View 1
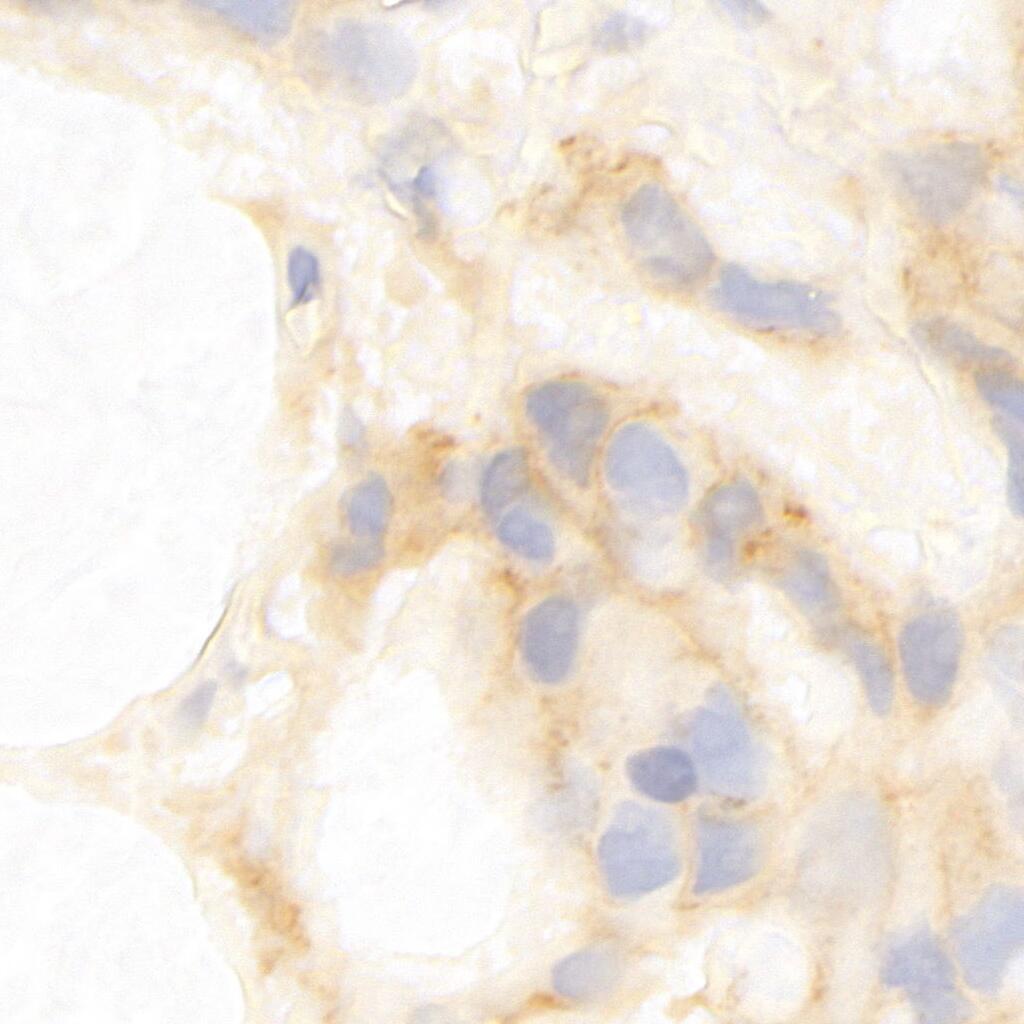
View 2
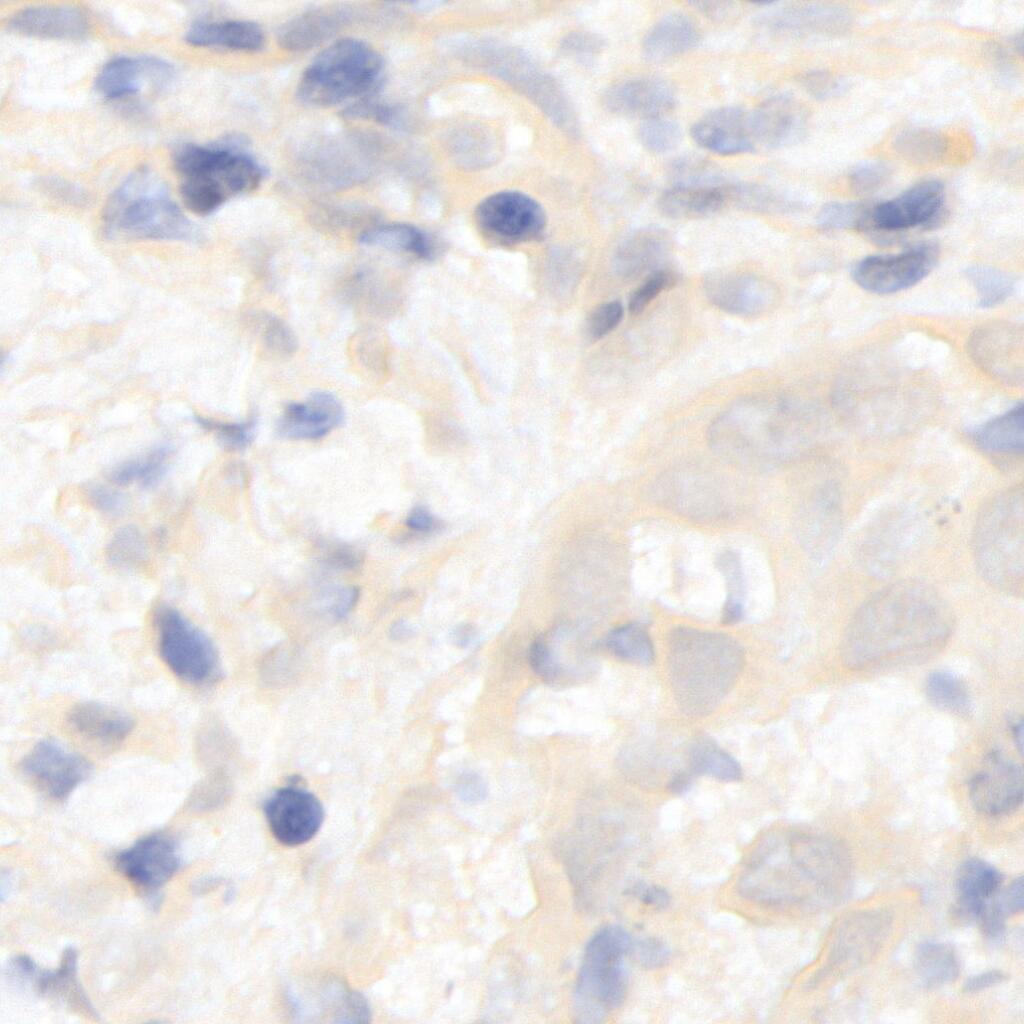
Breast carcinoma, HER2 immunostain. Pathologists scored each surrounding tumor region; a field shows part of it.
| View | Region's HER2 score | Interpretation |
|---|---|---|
| 1 | 1+ | negative |
| 2 | 0 | negative |